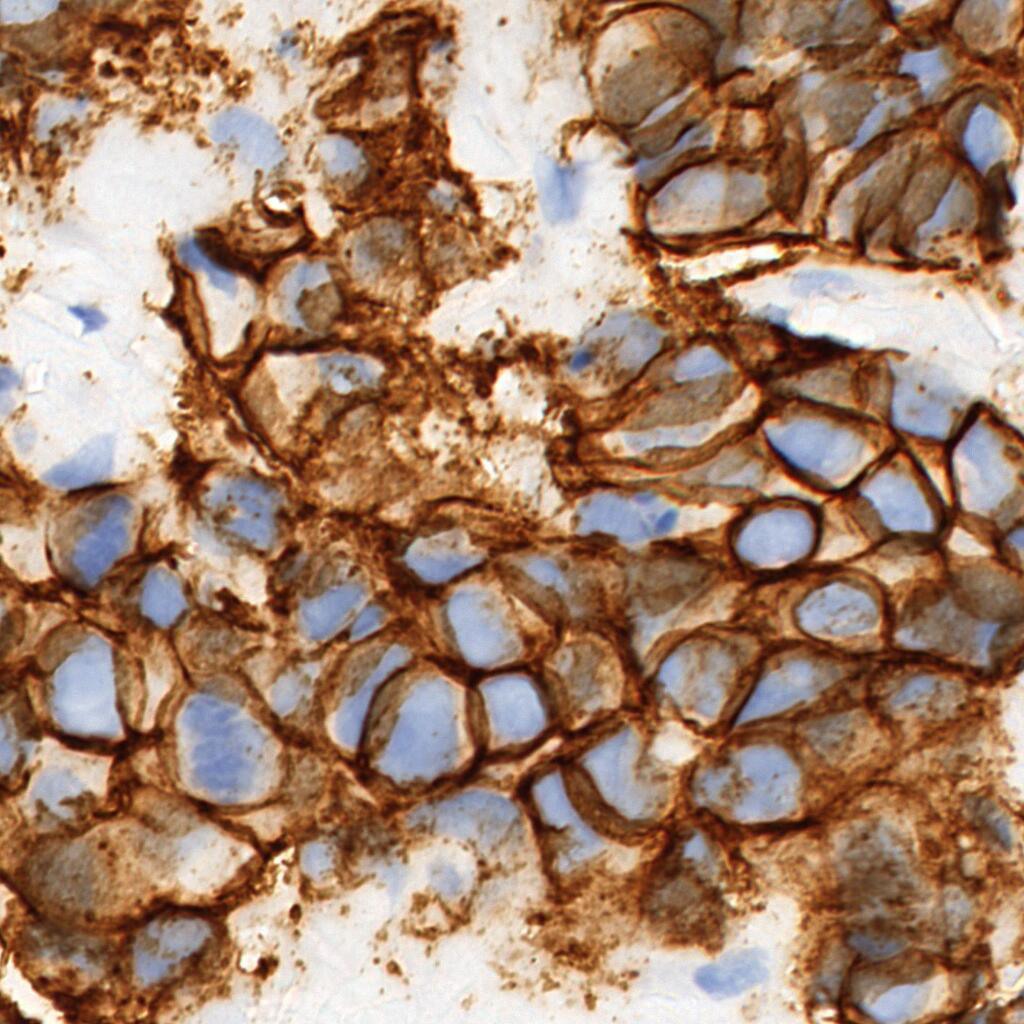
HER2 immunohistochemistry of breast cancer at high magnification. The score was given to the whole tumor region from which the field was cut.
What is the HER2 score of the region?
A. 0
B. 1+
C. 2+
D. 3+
D. 3+